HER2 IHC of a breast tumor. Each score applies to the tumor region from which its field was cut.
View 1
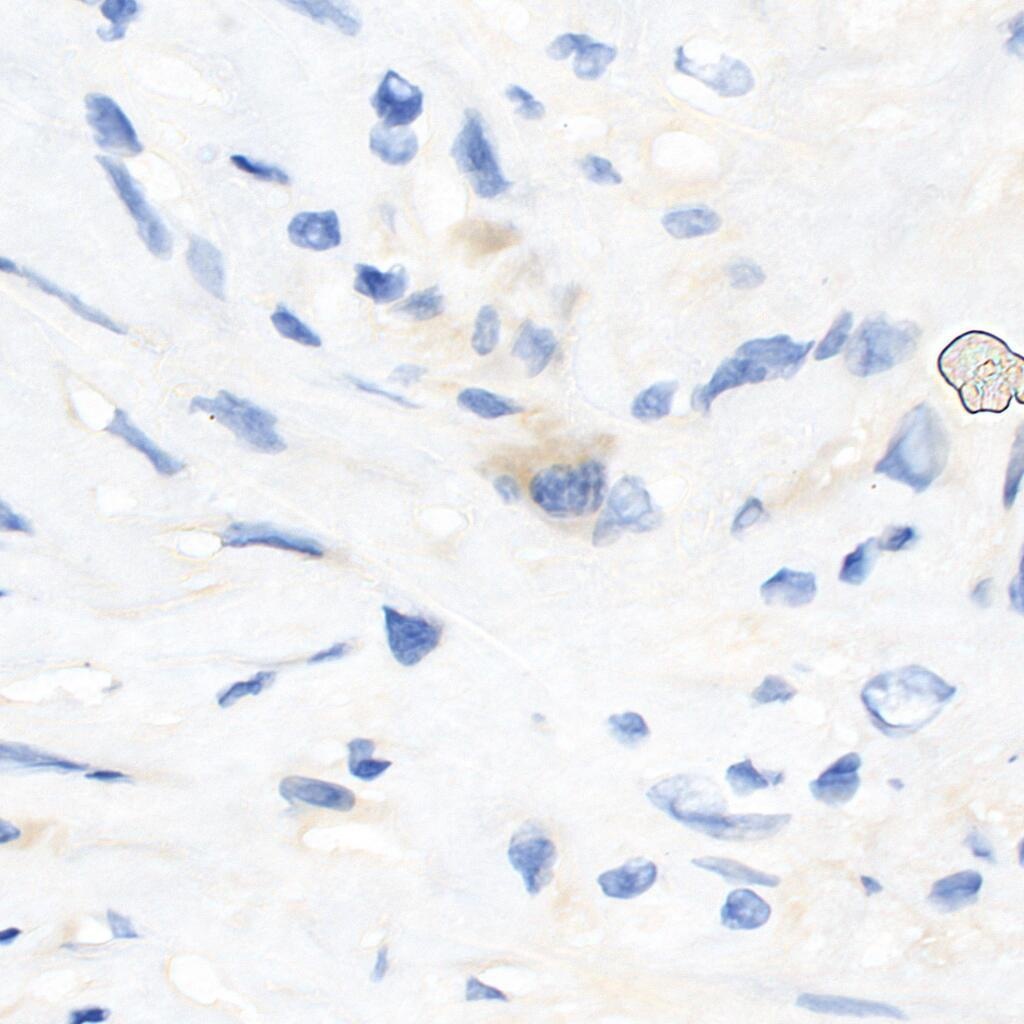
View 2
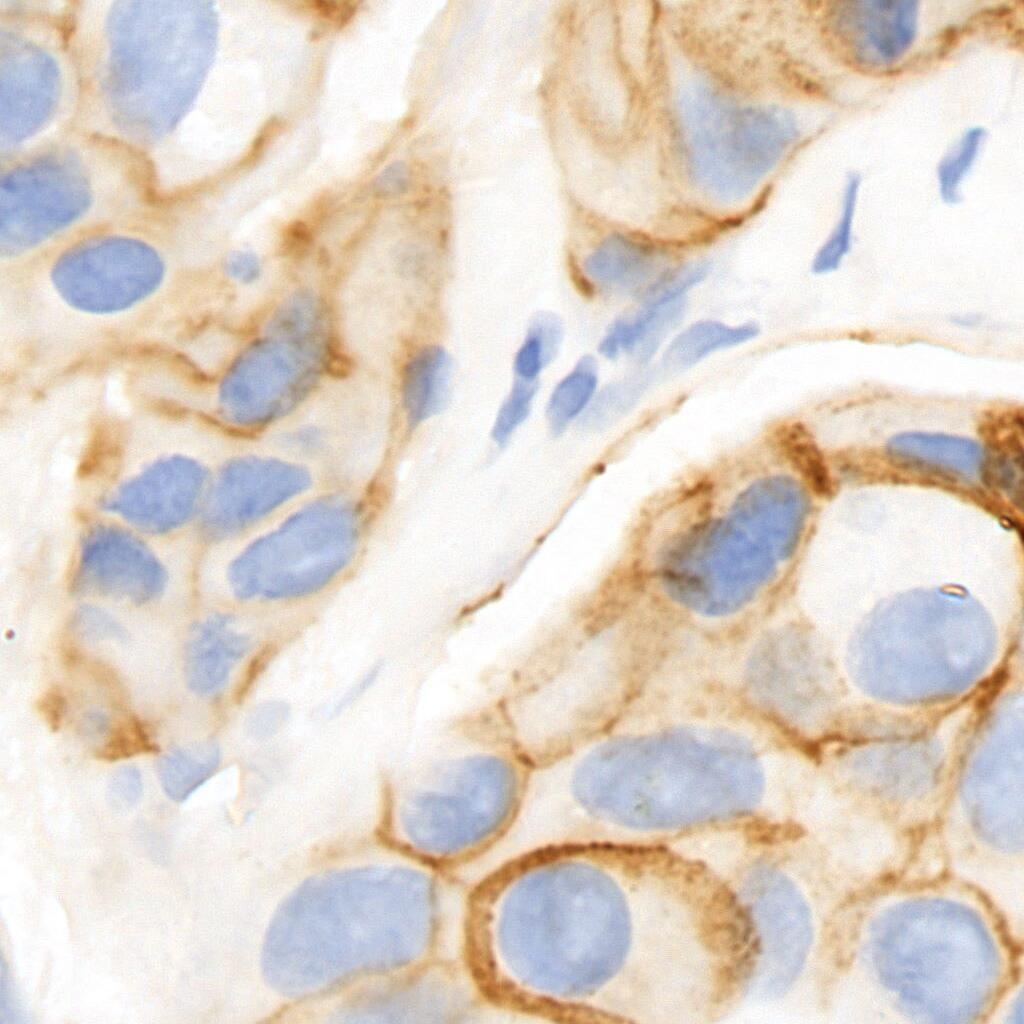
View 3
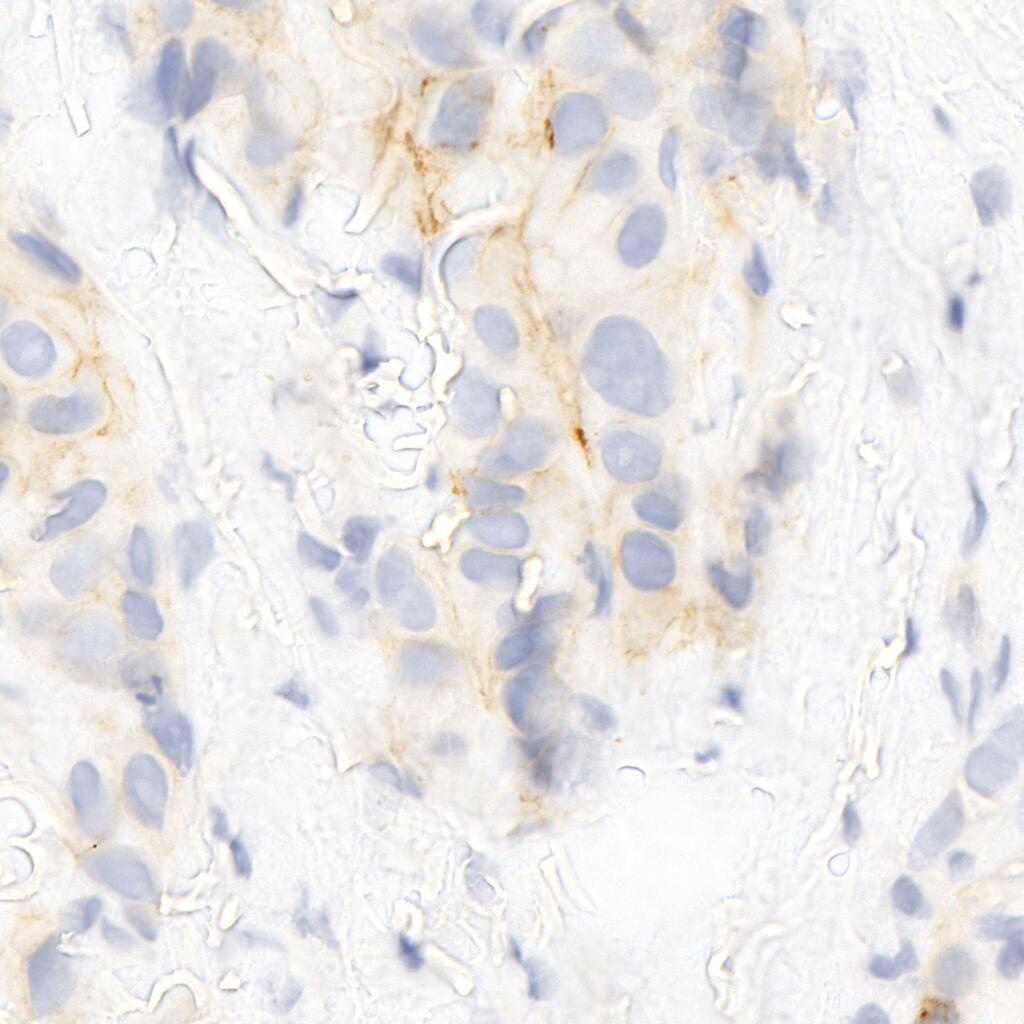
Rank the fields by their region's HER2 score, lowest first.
View 1 (0), View 3 (1+), View 2 (2+).
View 1: negative.
View 2: equivocal.
View 3: negative.